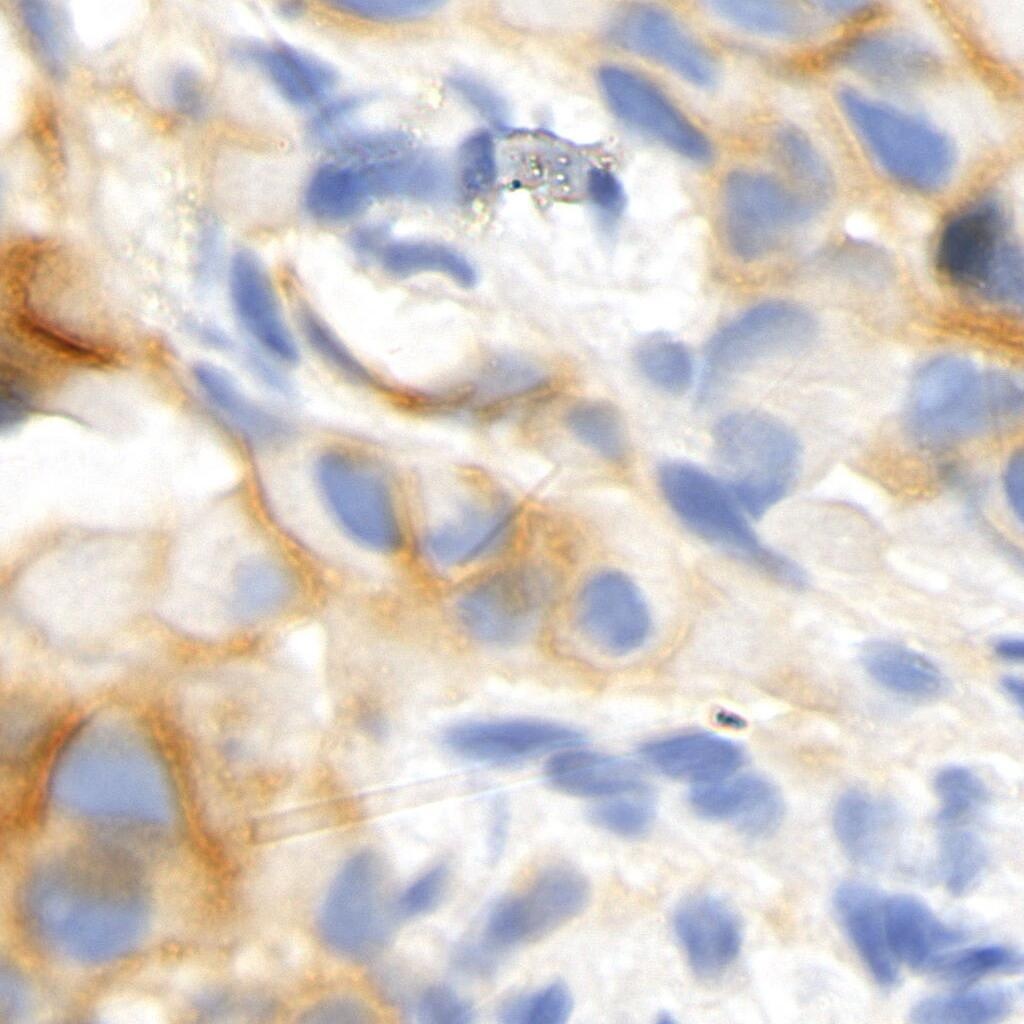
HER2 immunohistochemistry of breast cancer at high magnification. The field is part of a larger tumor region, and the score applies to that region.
IHC score of the tumor region: 2+ (equivocal).